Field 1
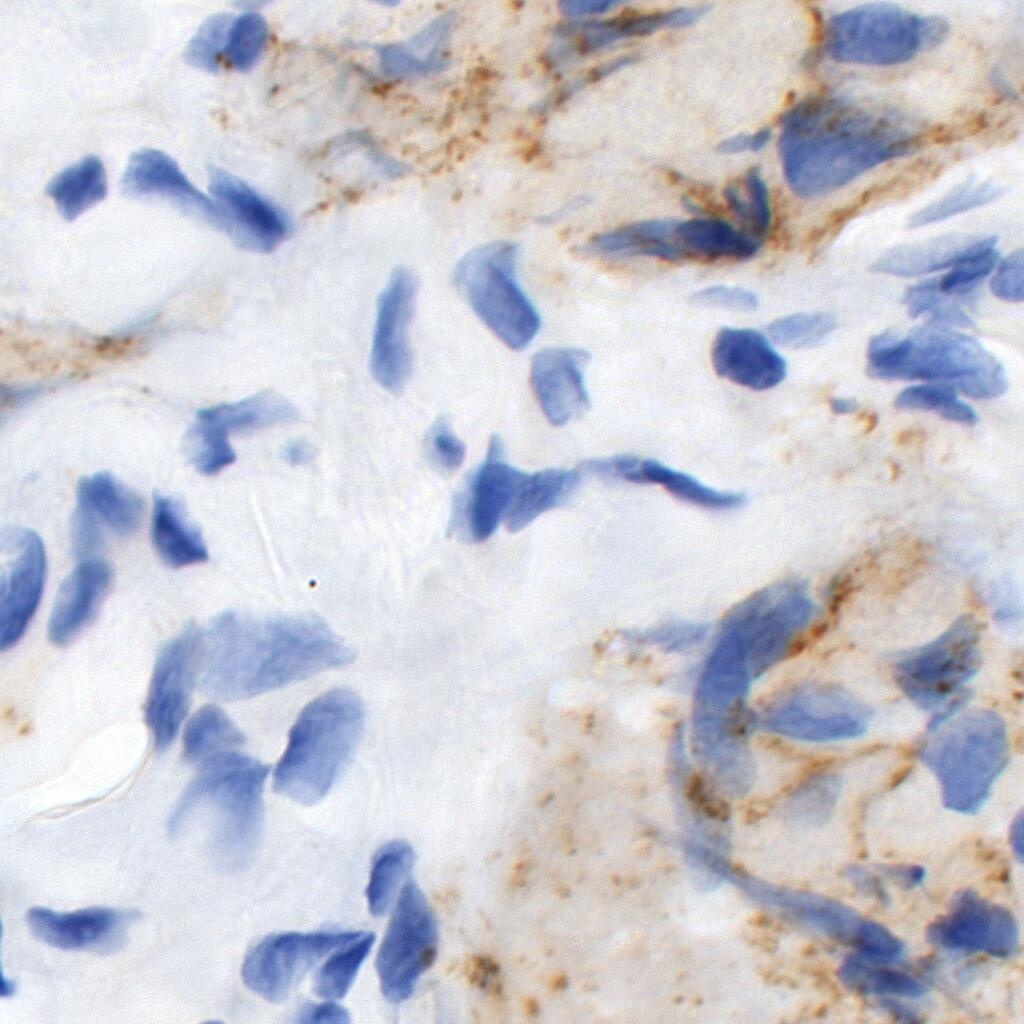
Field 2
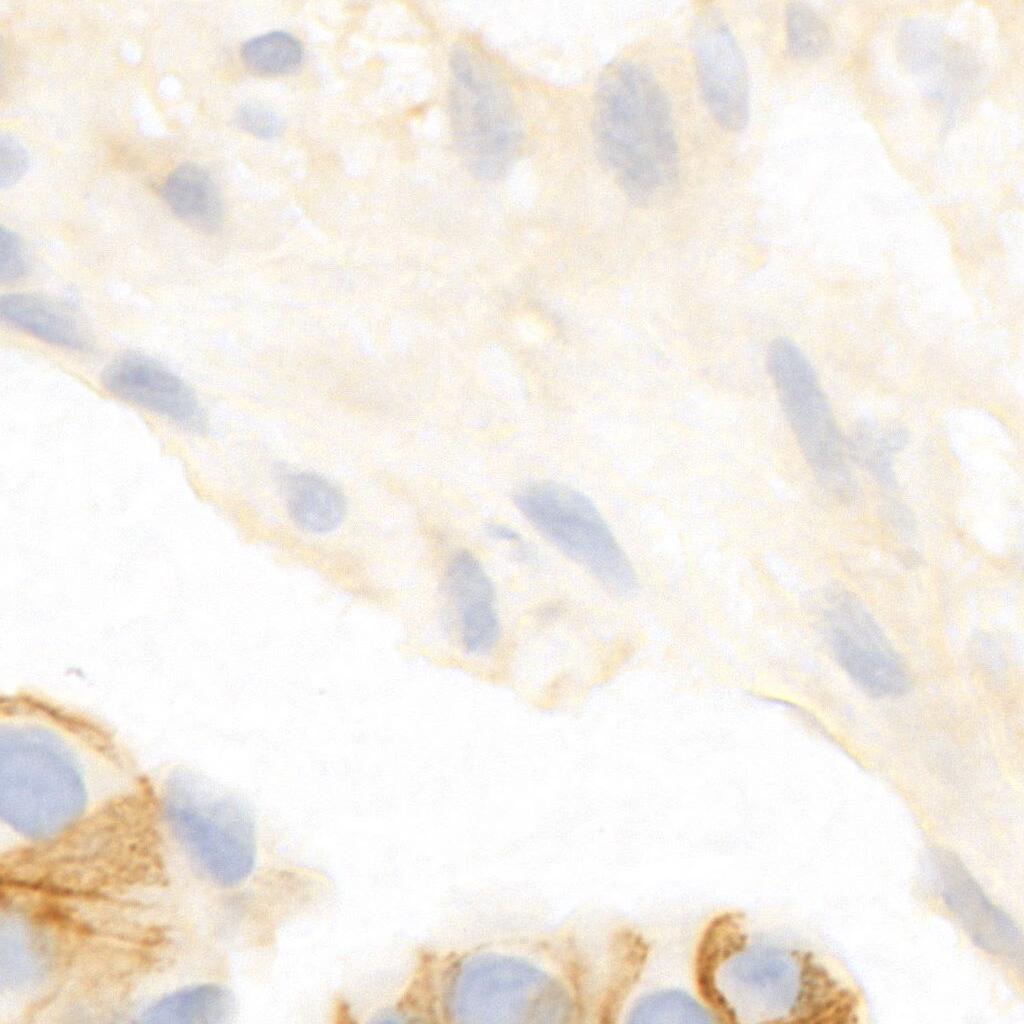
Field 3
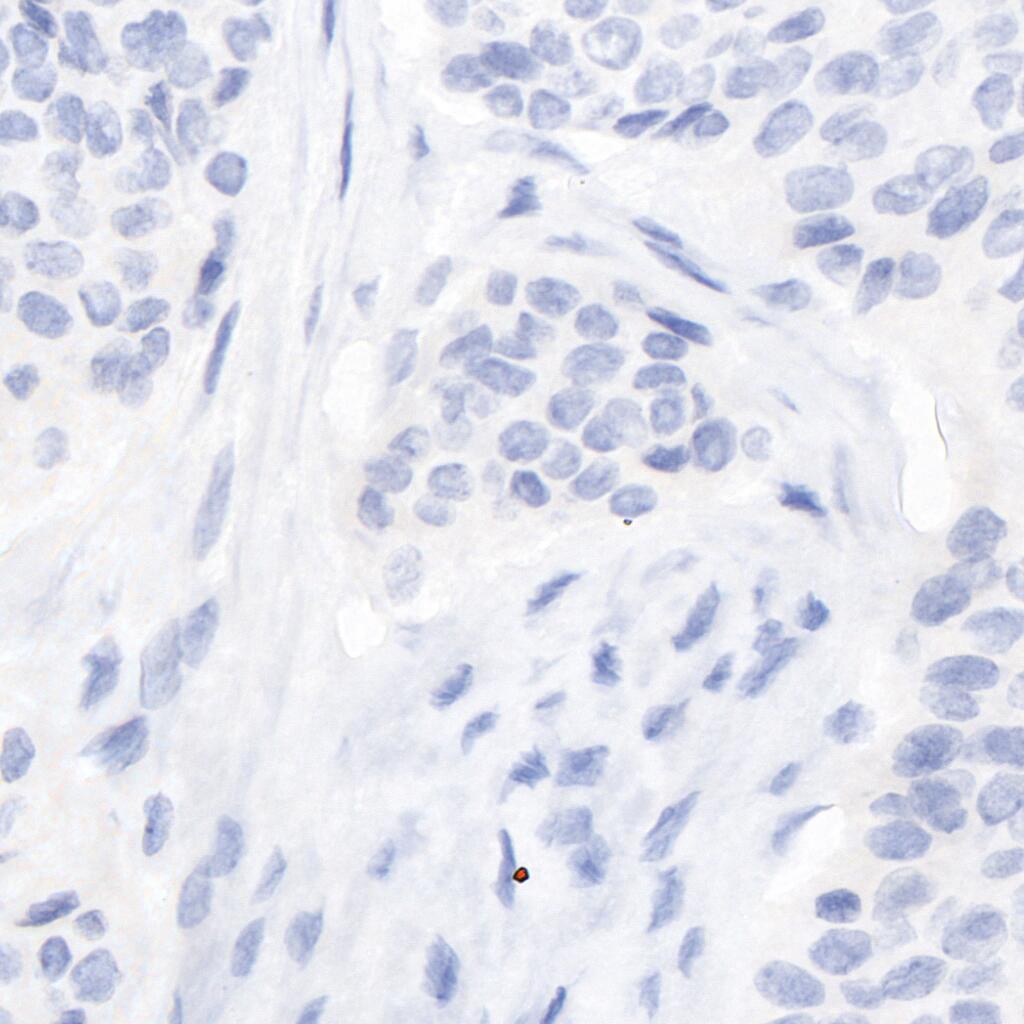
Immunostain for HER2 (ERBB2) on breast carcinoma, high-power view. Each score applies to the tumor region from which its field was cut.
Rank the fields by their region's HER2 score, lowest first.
Field 3 (0), Field 2 (1+), Field 1 (2+).
Field 1: equivocal.
Field 2: negative.
Field 3: negative.